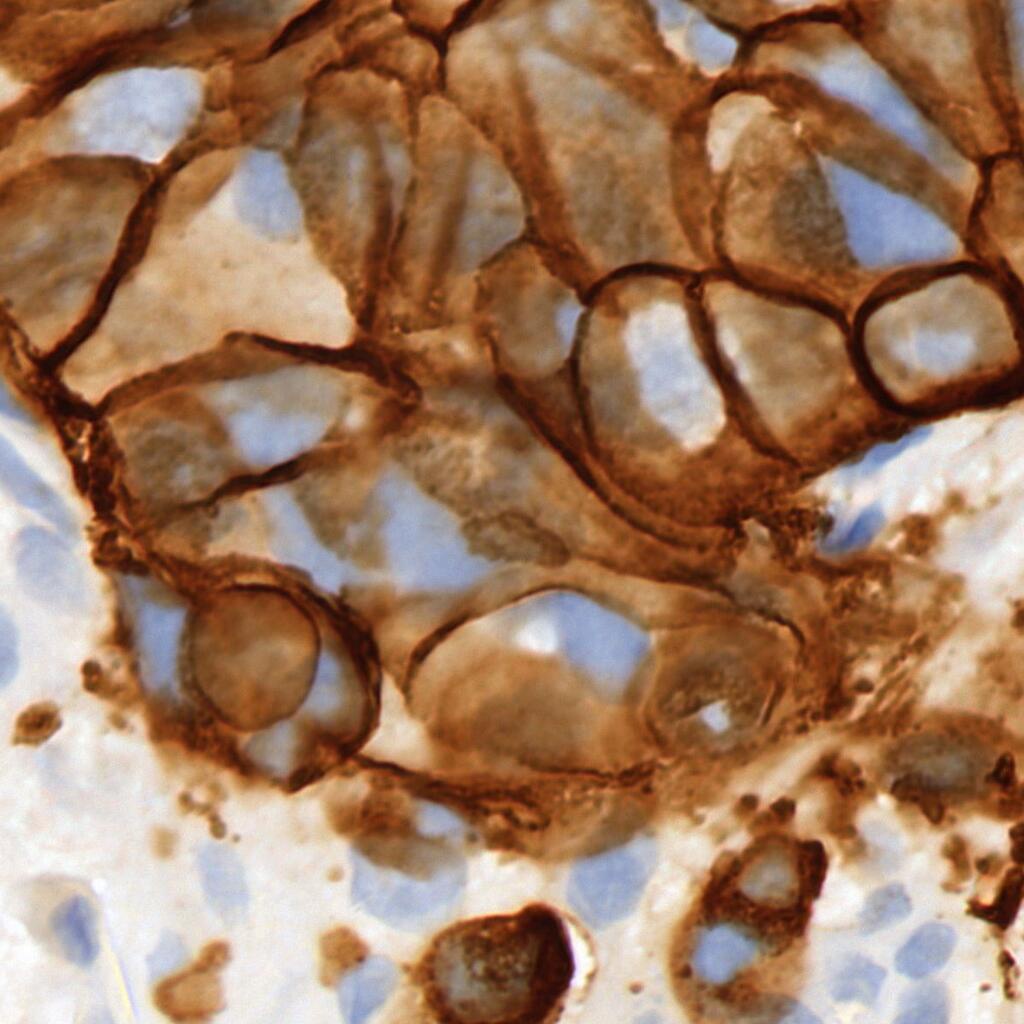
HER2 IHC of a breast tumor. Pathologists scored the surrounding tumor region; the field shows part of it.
Region's HER2 IHC score: 3+, positive. This score means strong, complete circumferential membrane staining in more than 10% of tumor cells.